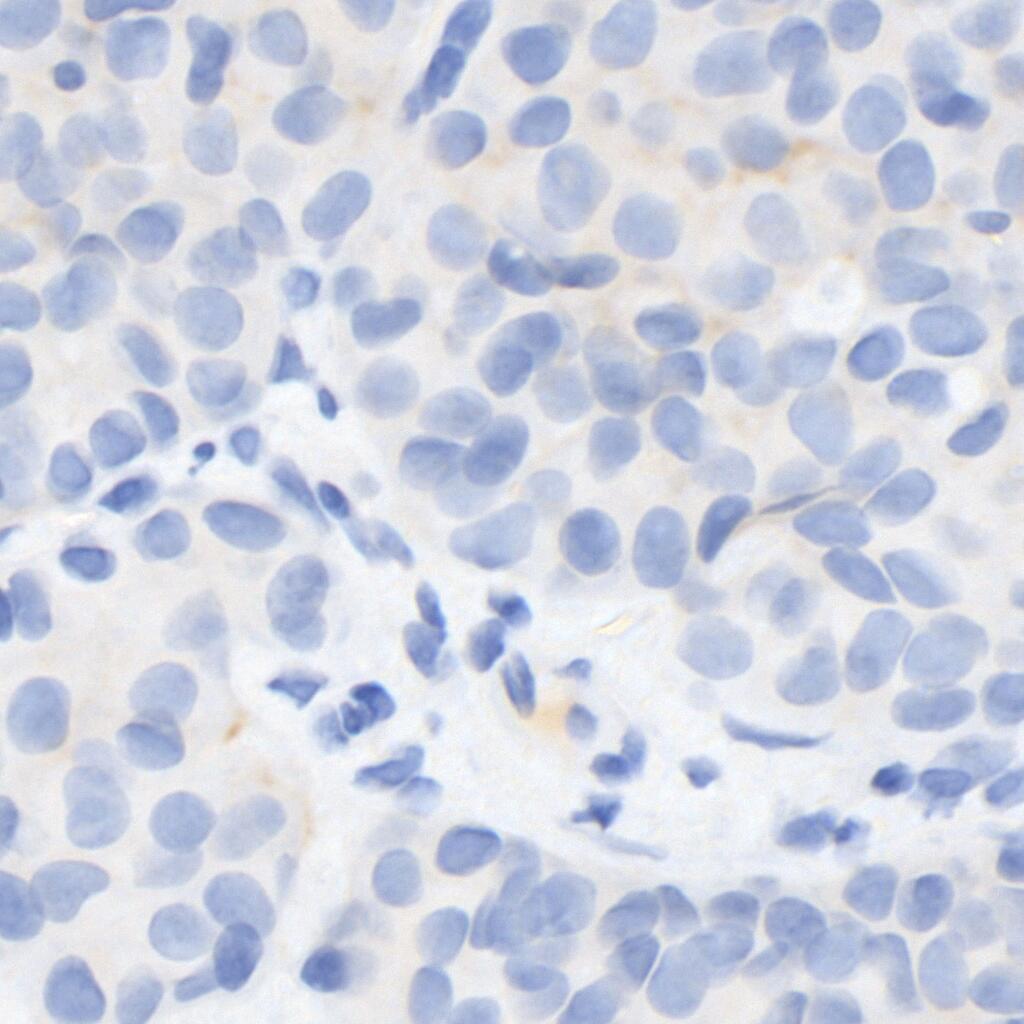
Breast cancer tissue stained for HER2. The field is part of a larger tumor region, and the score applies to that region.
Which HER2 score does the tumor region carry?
HER2 score of the region: 0, negative. One field does not decide a patient's score, which is read over all tumor cells in the specimen.